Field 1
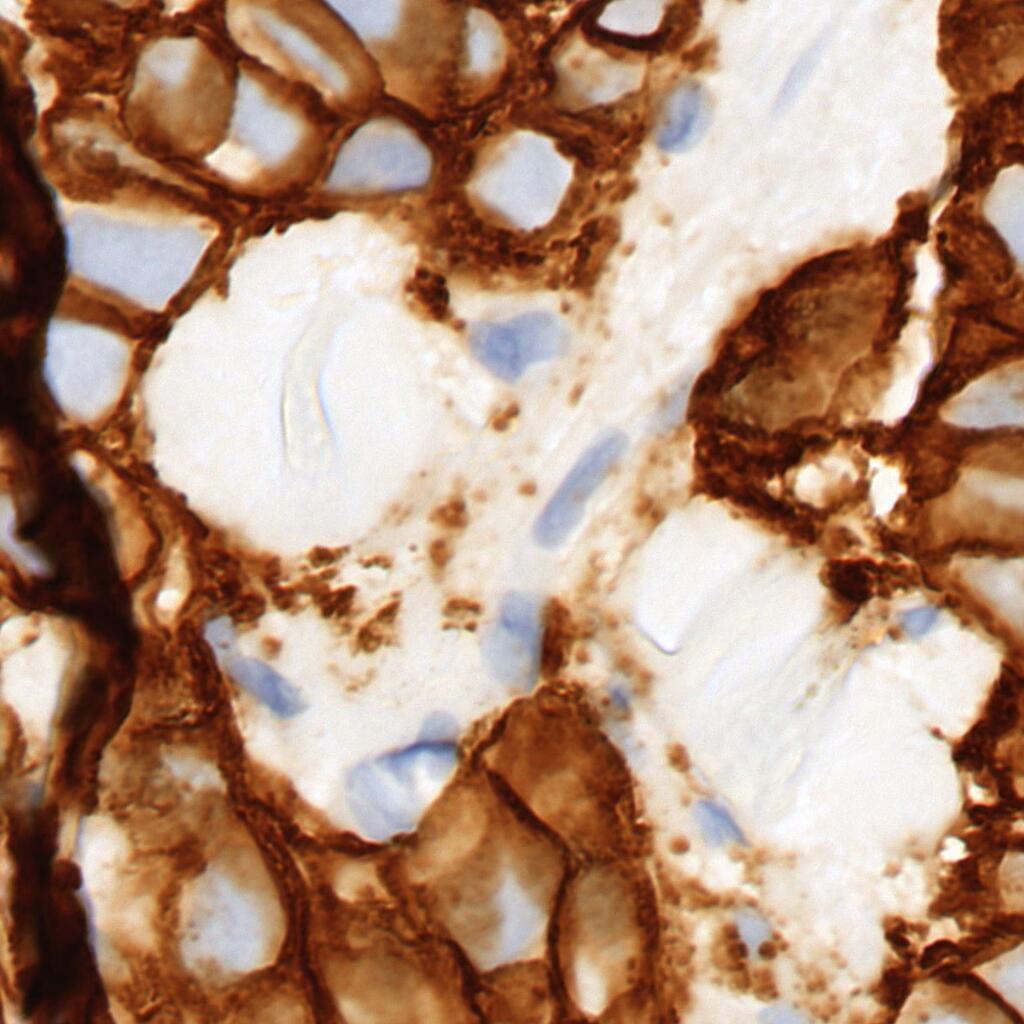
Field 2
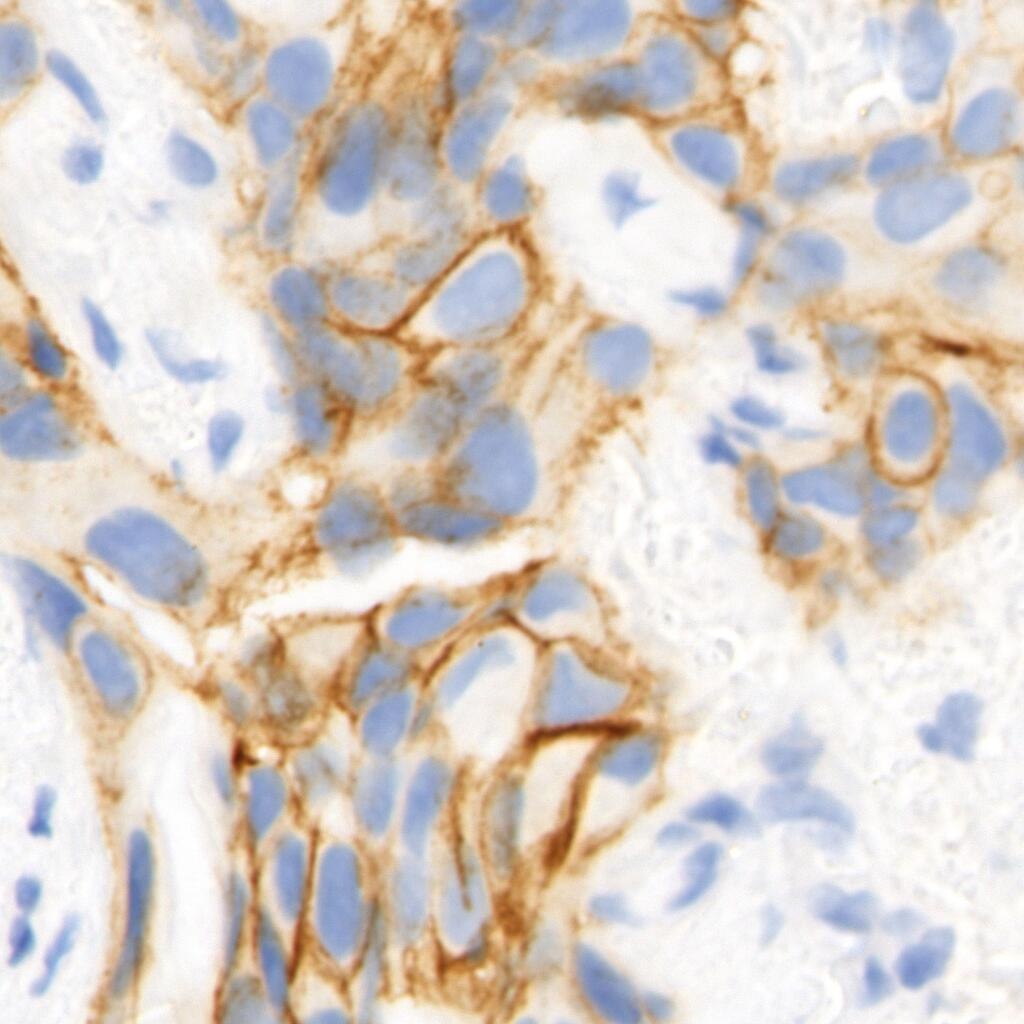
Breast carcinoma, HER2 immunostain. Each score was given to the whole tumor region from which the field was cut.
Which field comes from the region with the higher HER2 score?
The region of Field 1 (3+) scores higher than the region of Field 2 (2+).
Field 1: positive.
Field 2: equivocal.